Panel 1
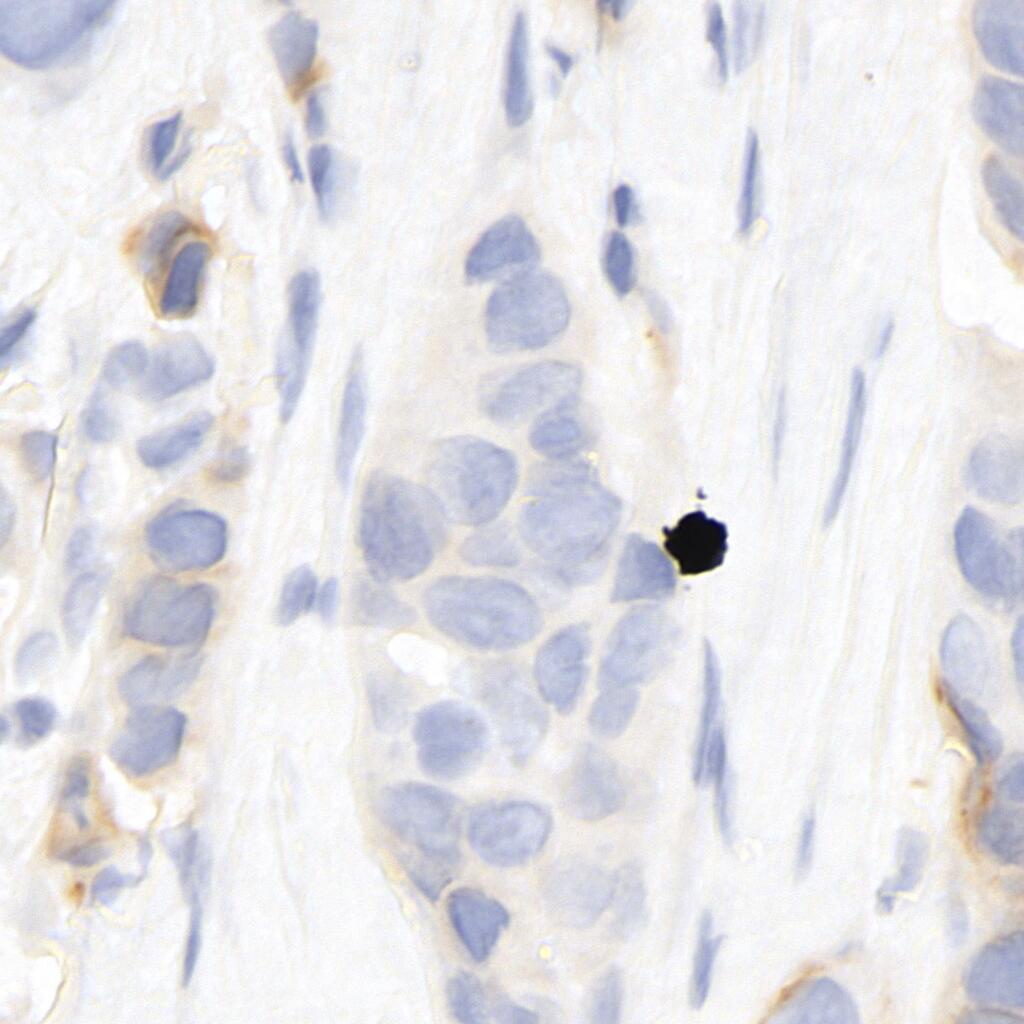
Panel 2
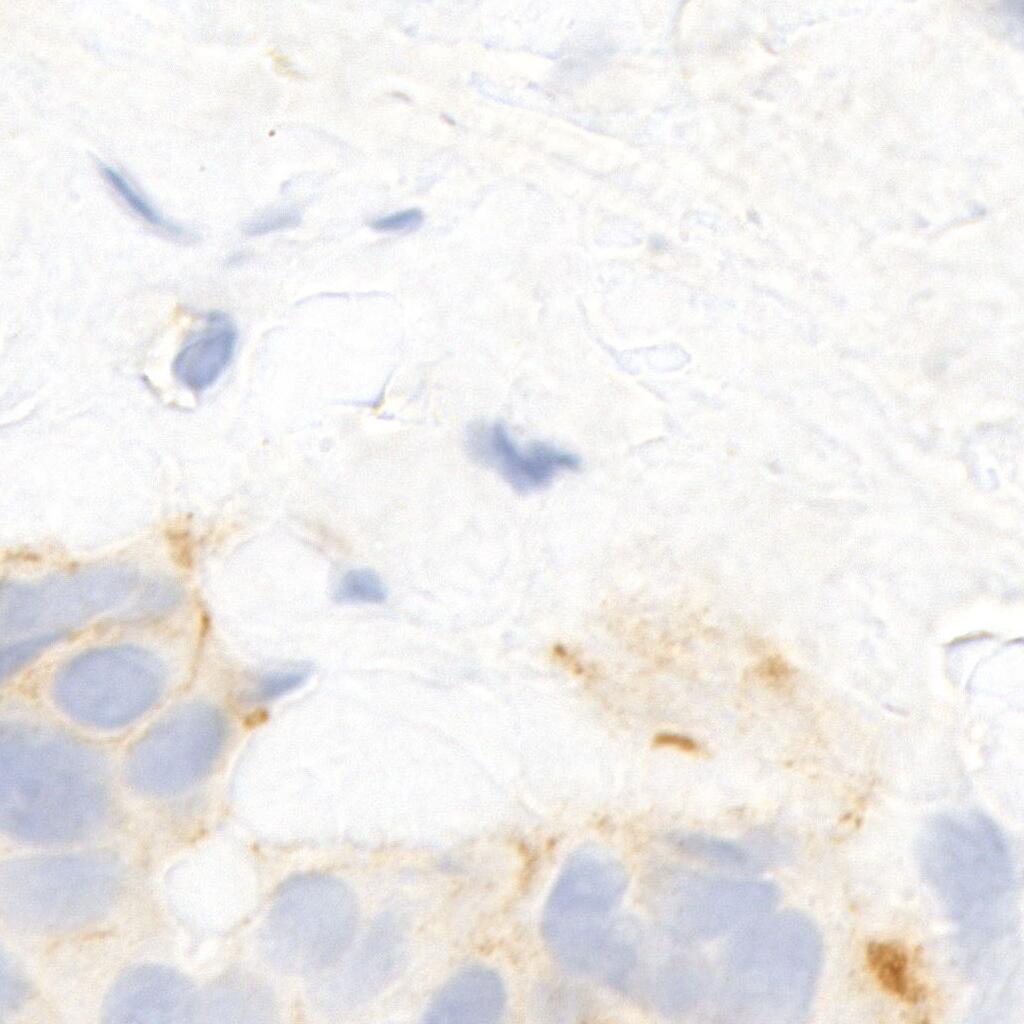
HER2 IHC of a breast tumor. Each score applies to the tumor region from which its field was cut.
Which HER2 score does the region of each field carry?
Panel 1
IHC score of the tumor region: 1+, negative.
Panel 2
HER2 score of the region: 1+ (negative).